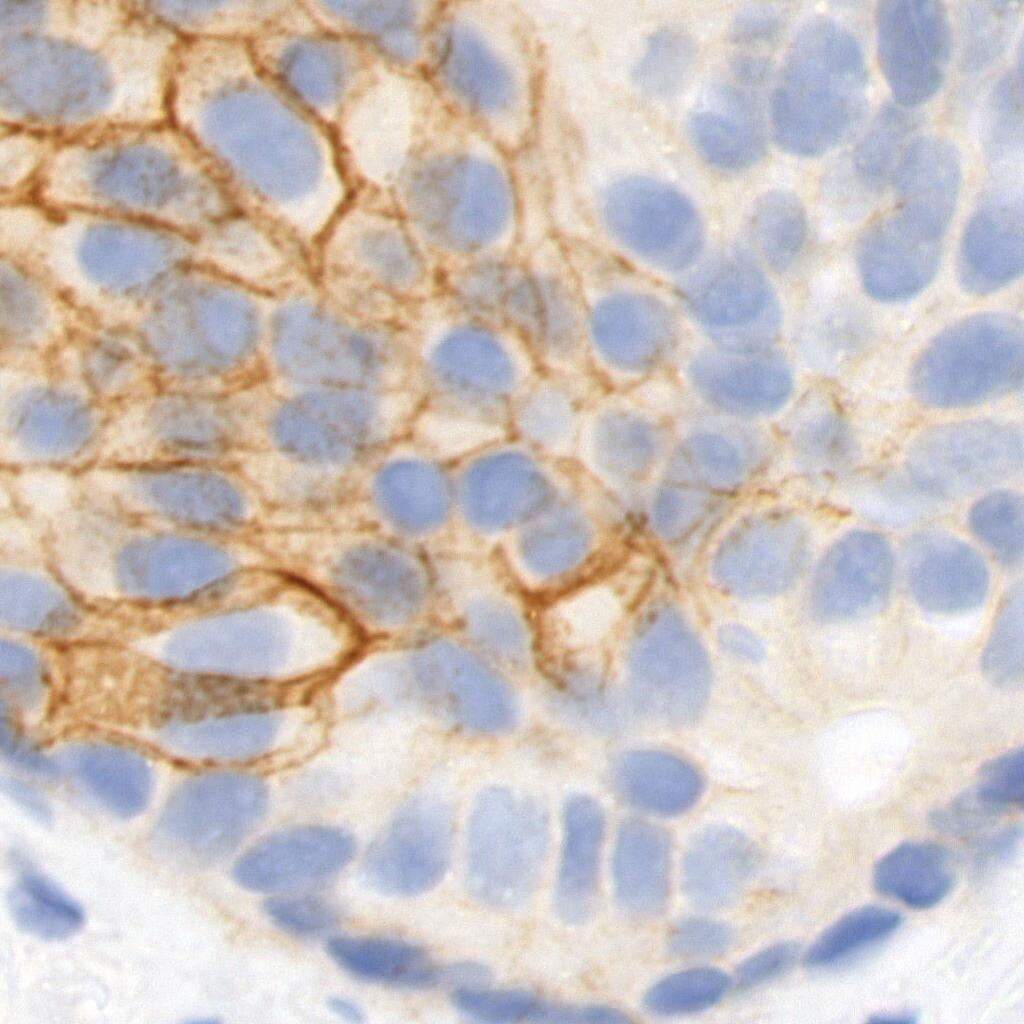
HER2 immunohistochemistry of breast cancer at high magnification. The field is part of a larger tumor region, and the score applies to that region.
IHC score of the tumor region: 2+
Interpretation: equivocal. In situ hybridization is needed.